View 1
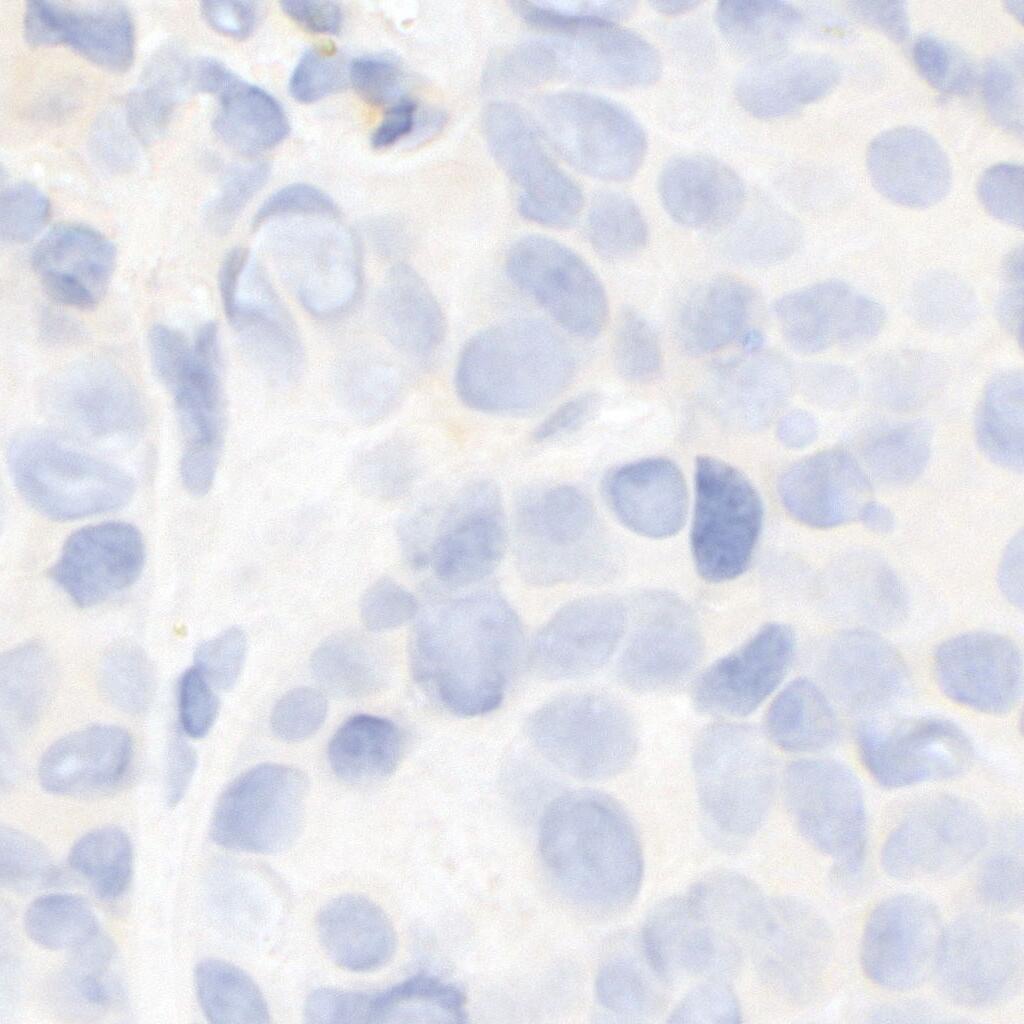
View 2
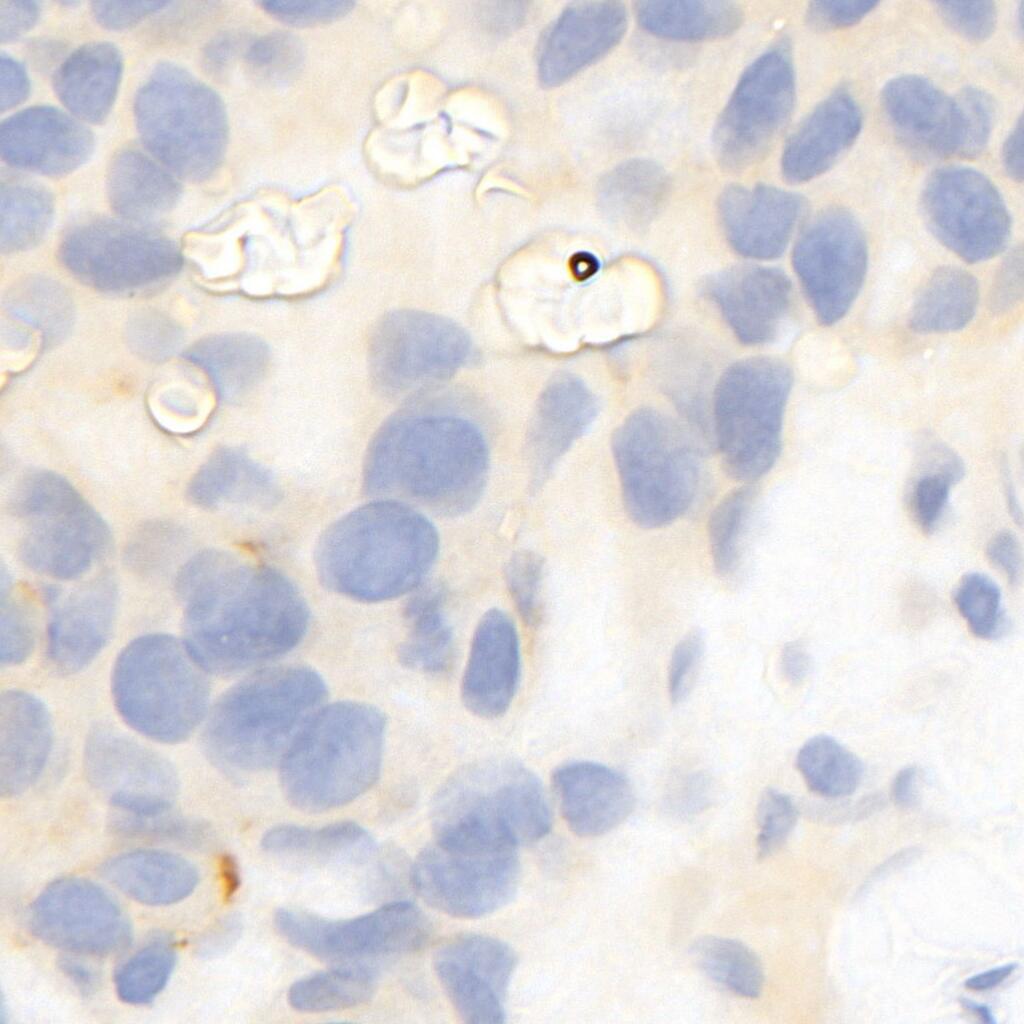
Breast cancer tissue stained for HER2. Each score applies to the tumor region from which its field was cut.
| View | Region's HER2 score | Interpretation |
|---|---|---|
| 1 | 0 | negative |
| 2 | 0 | negative |